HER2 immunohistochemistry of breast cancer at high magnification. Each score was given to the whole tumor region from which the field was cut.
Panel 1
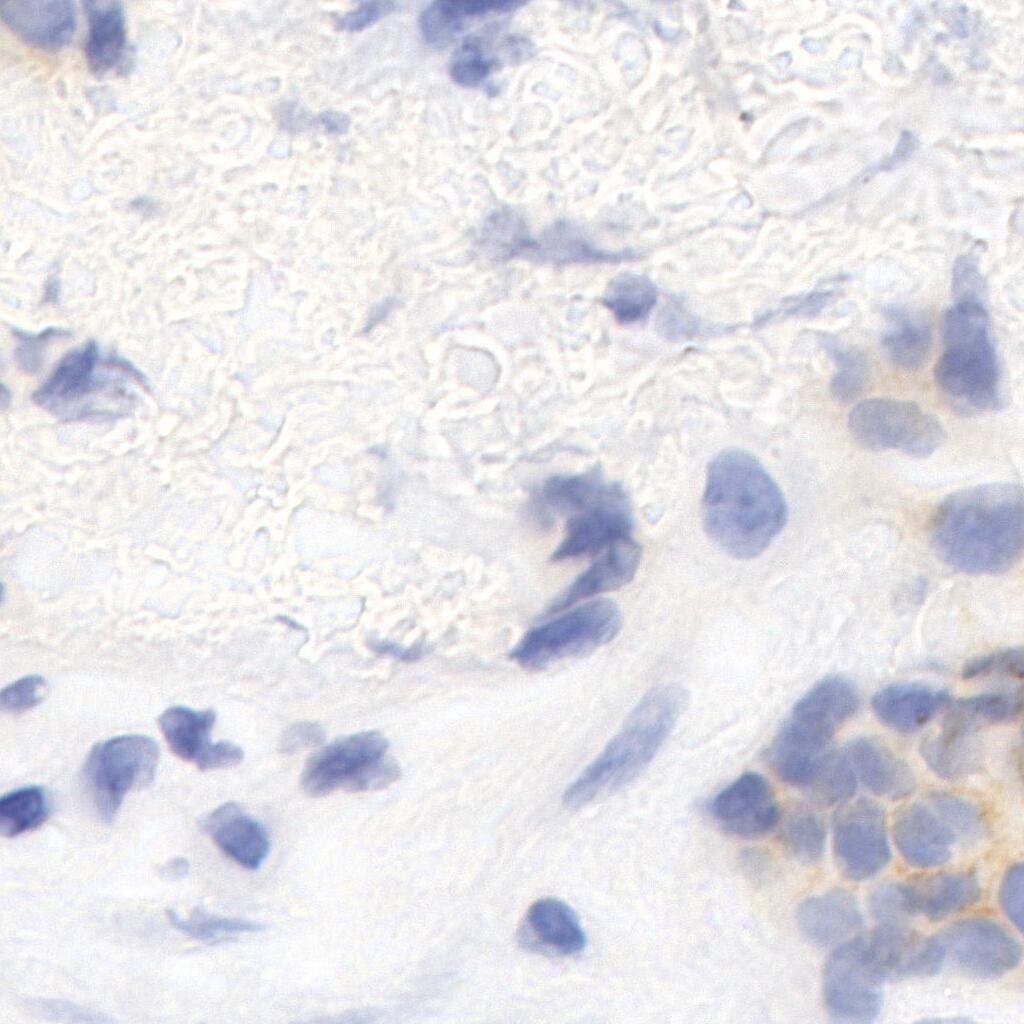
{"region_her2_ihc_score": "0", "interpretation": "negative"}
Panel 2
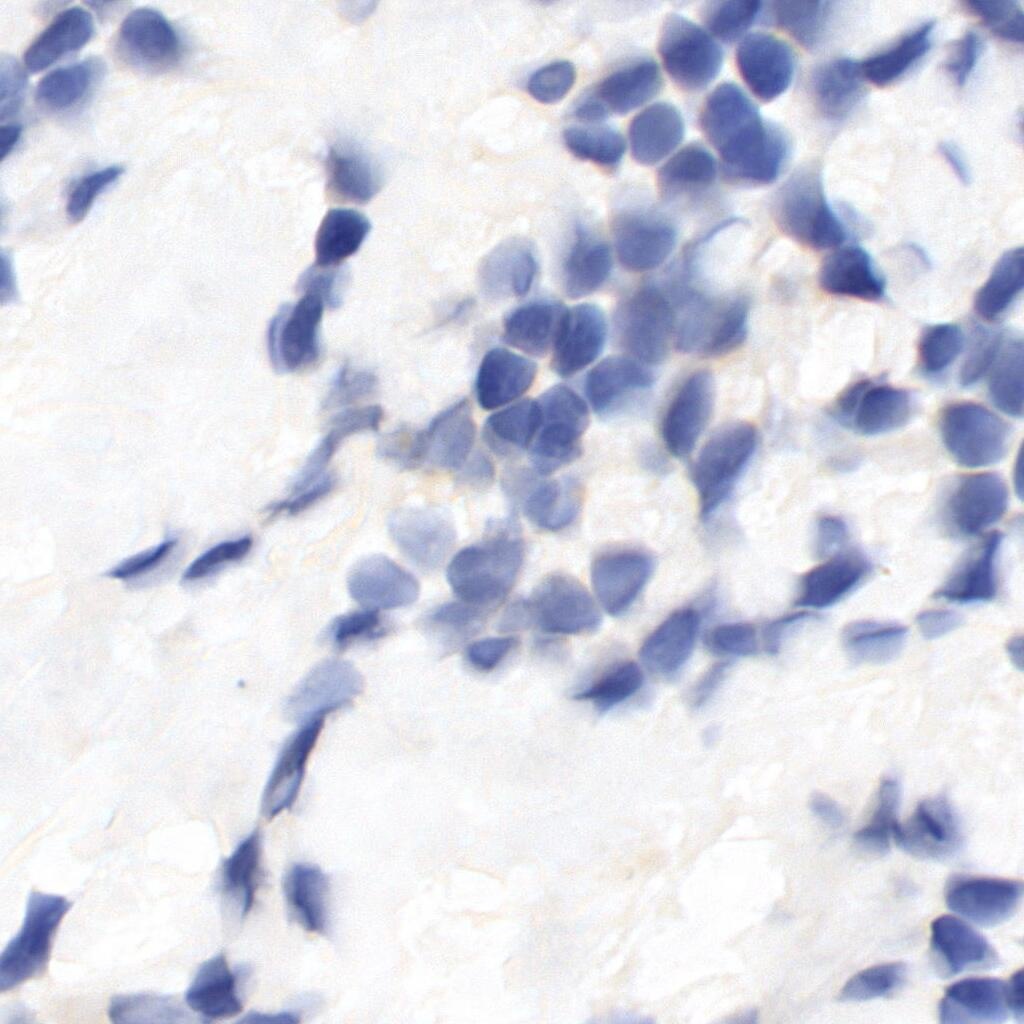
{"region_her2_ihc_score": "0", "interpretation": "negative"}